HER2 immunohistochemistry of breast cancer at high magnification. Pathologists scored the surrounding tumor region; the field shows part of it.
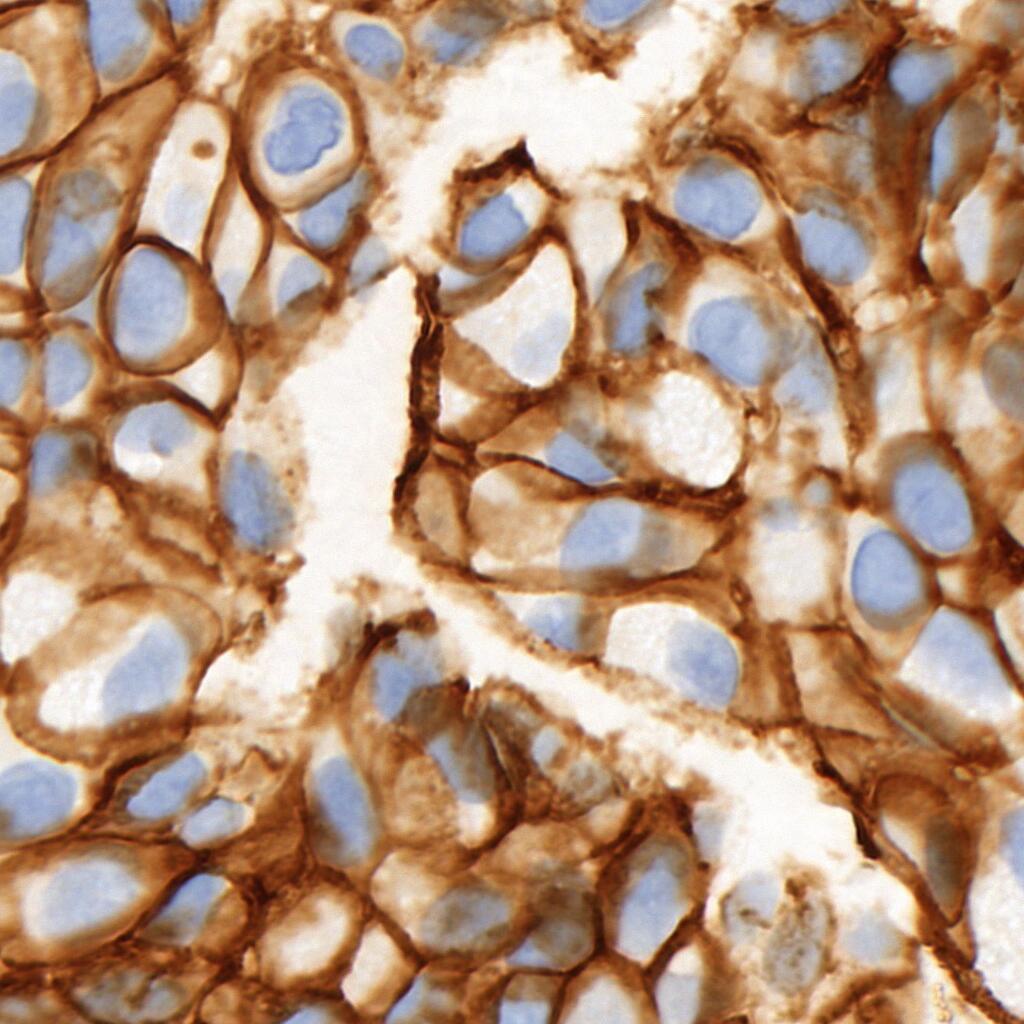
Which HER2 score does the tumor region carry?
Region's HER2 IHC score: 3+, positive. This score means strong, complete circumferential membrane staining in more than 10% of tumor cells. A patient's HER2 score is read over the whole tumor, not one field.